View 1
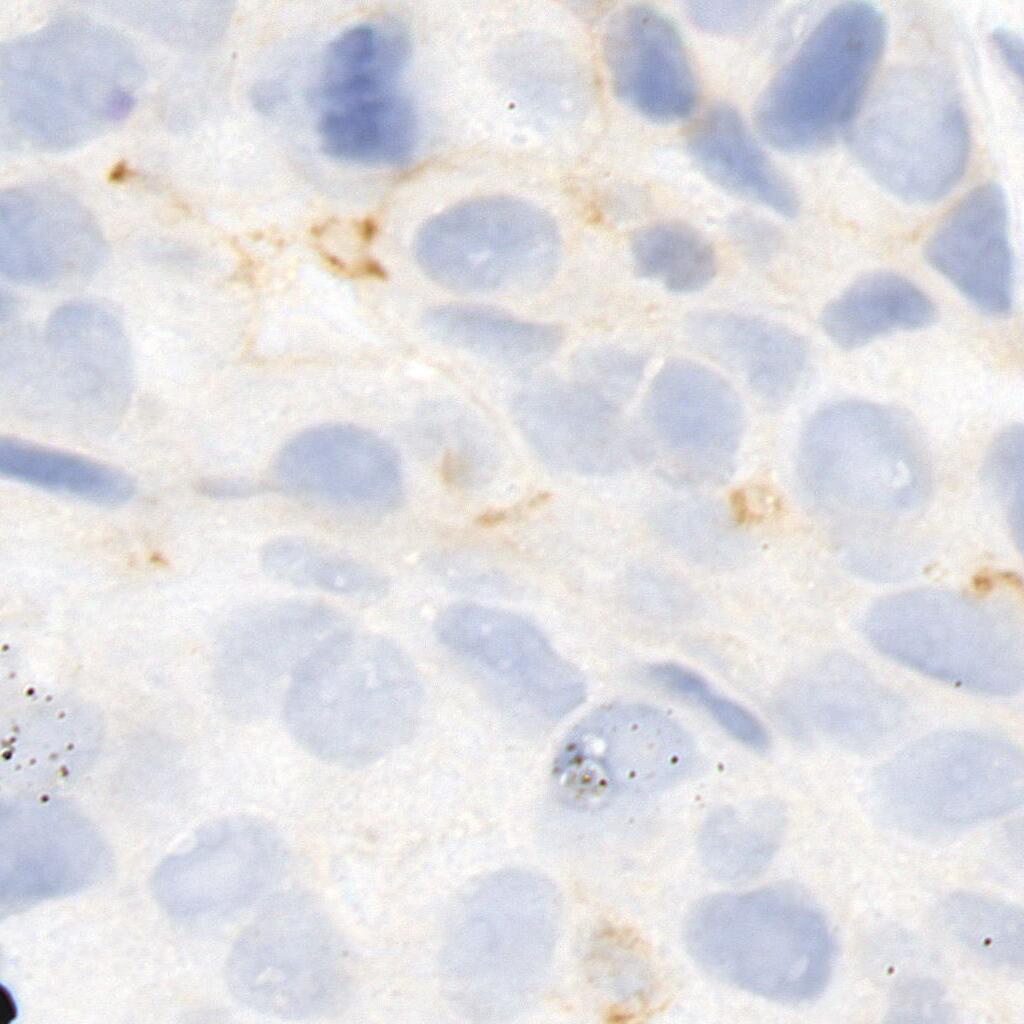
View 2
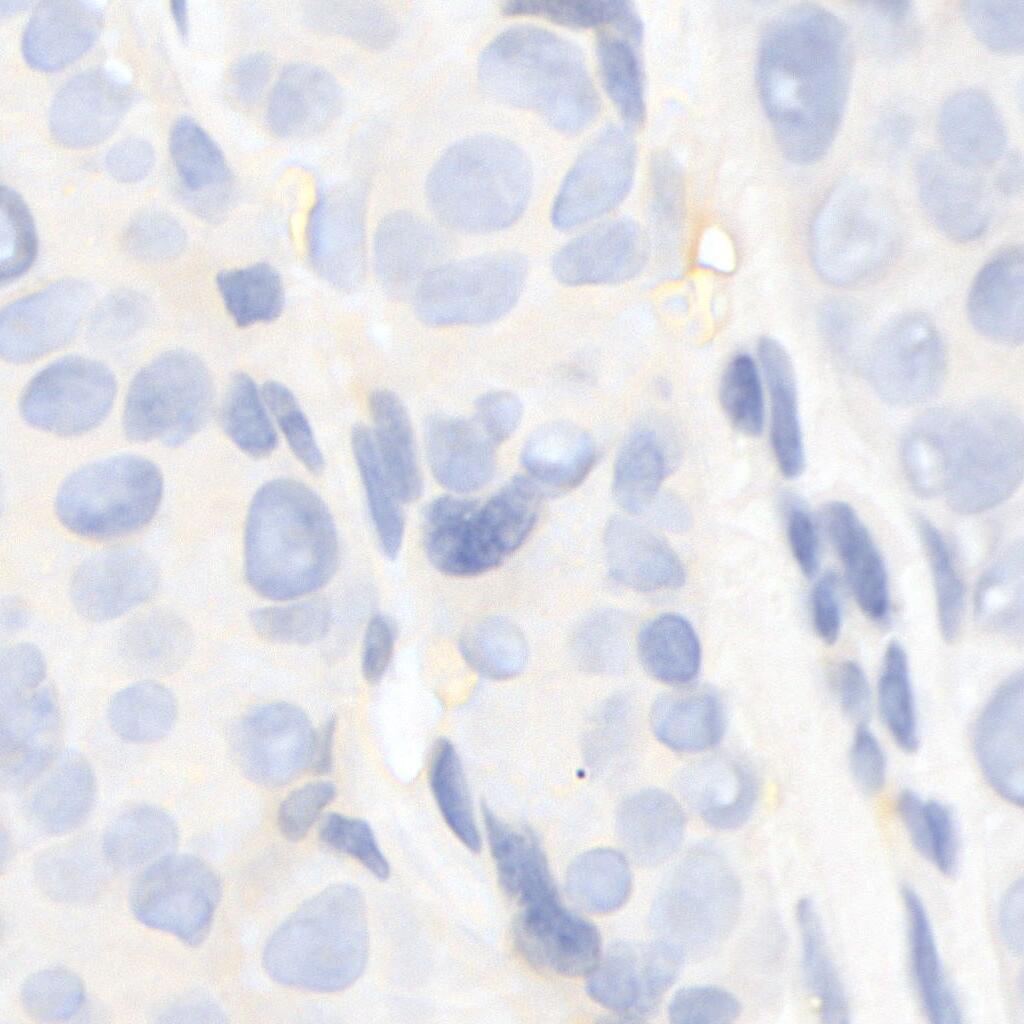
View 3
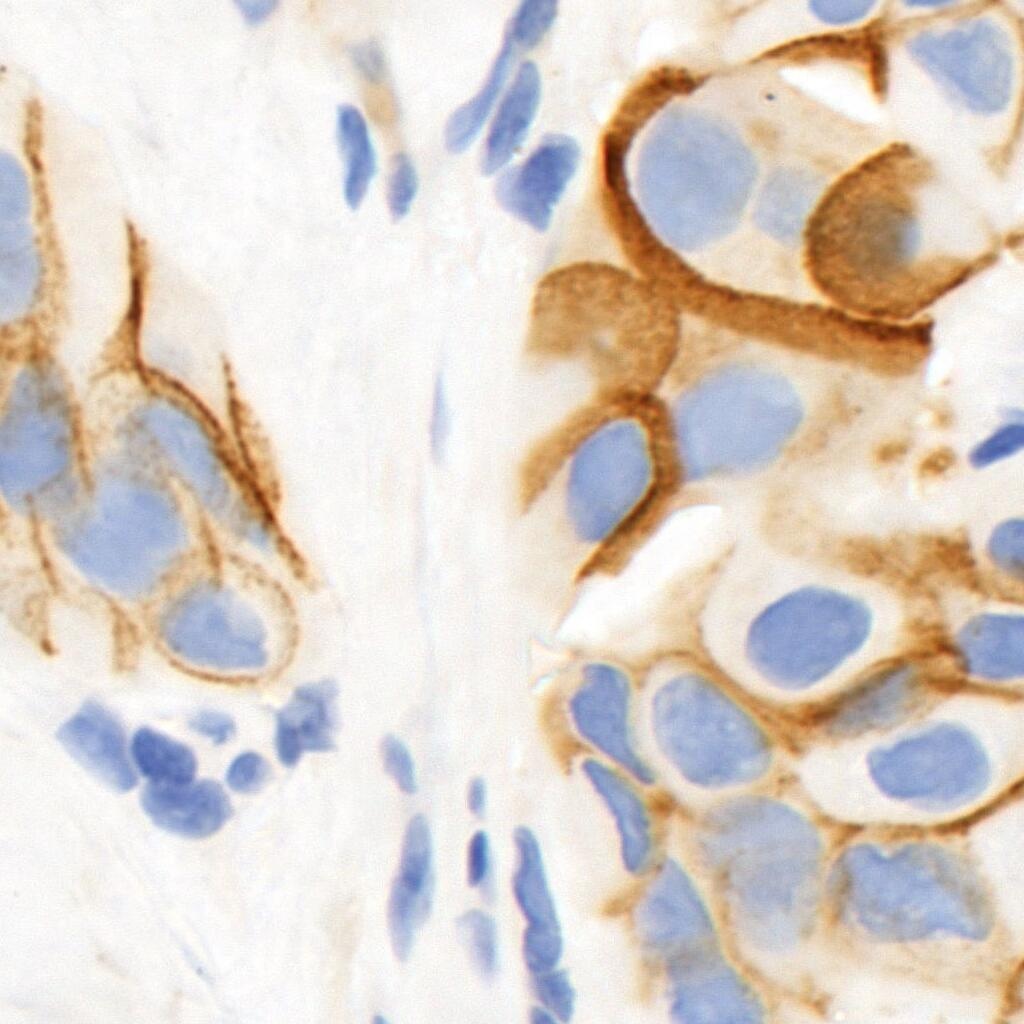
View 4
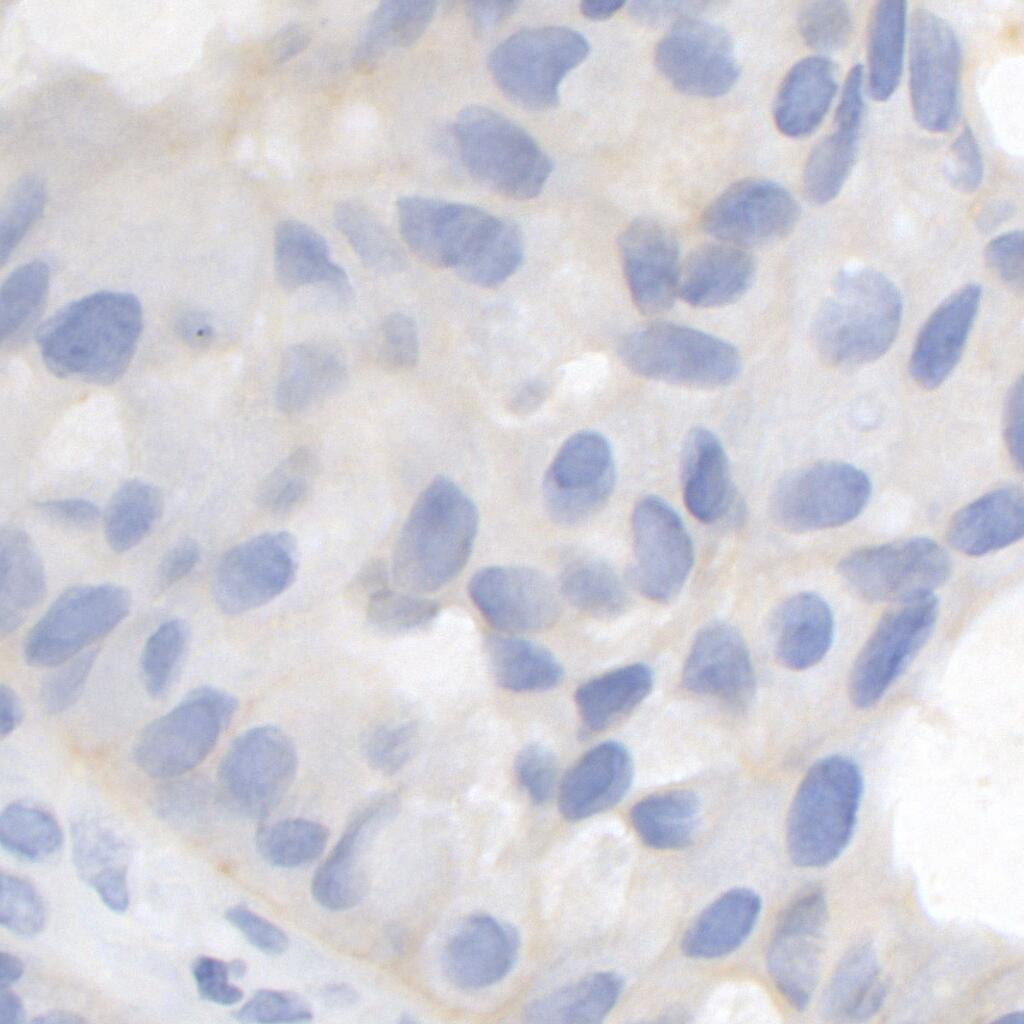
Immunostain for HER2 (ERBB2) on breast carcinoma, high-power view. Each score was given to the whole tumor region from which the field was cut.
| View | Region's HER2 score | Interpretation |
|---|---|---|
| 1 | 0 | negative |
| 2 | 0 | negative |
| 3 | 2+ | equivocal |
| 4 | 0 | negative |